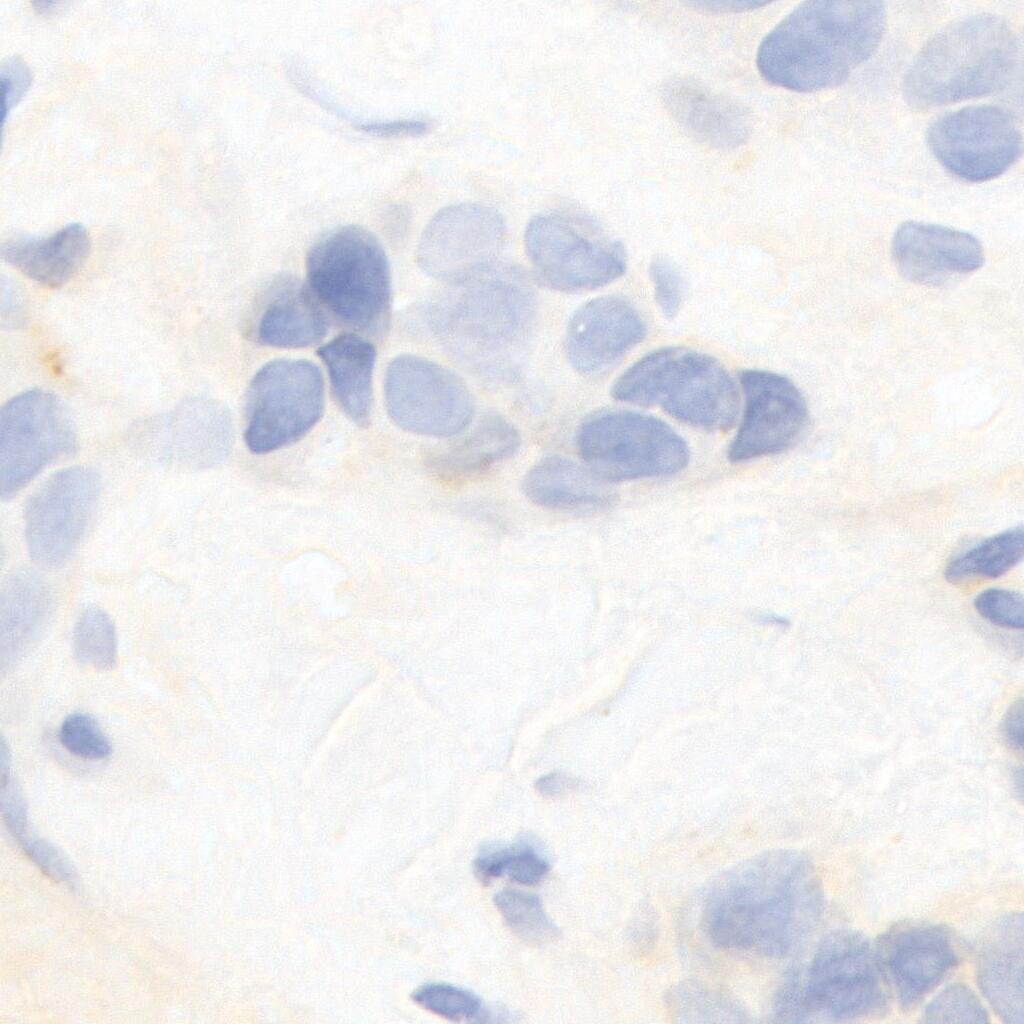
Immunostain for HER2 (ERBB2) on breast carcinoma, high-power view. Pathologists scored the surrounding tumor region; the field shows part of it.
HER2 score of the region: 0
Interpretation: negative